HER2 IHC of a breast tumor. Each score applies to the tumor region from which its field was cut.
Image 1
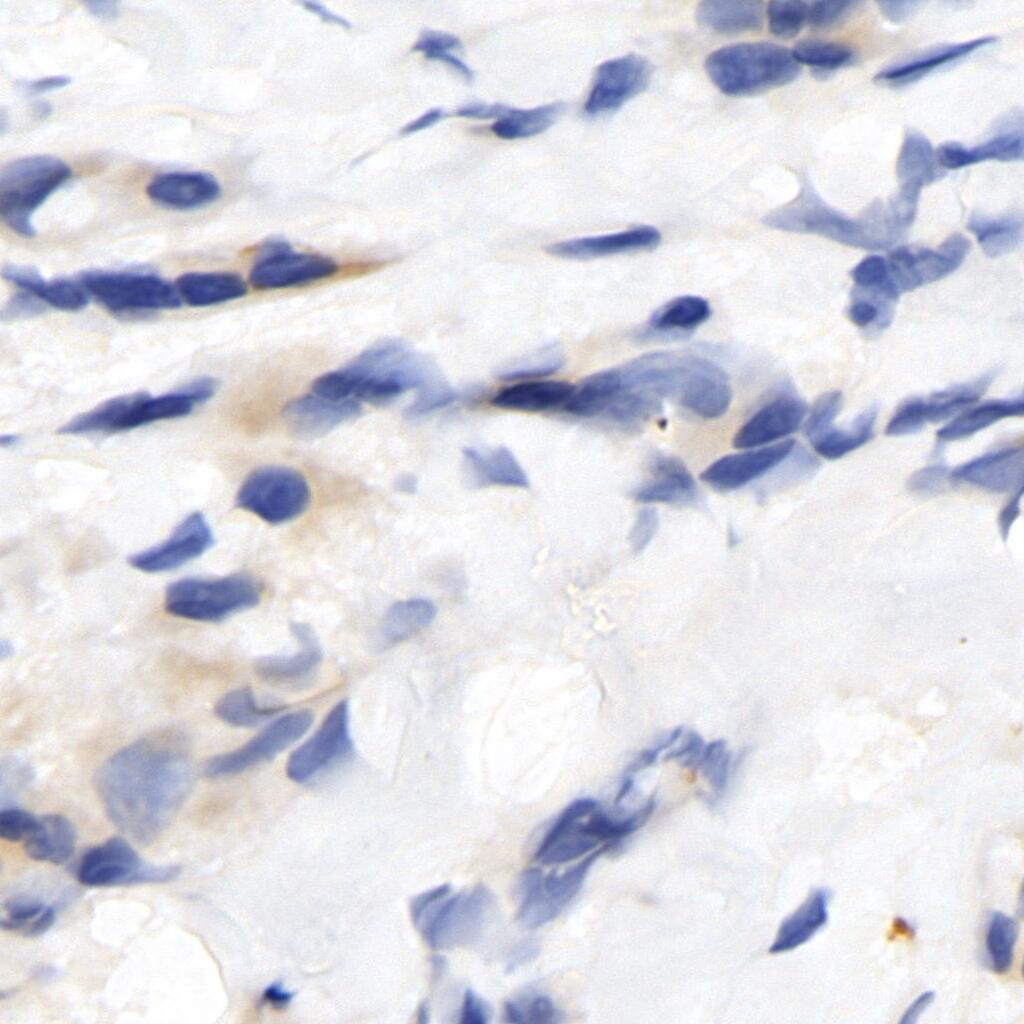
Region's HER2 IHC score: 0
Interpretation: negative
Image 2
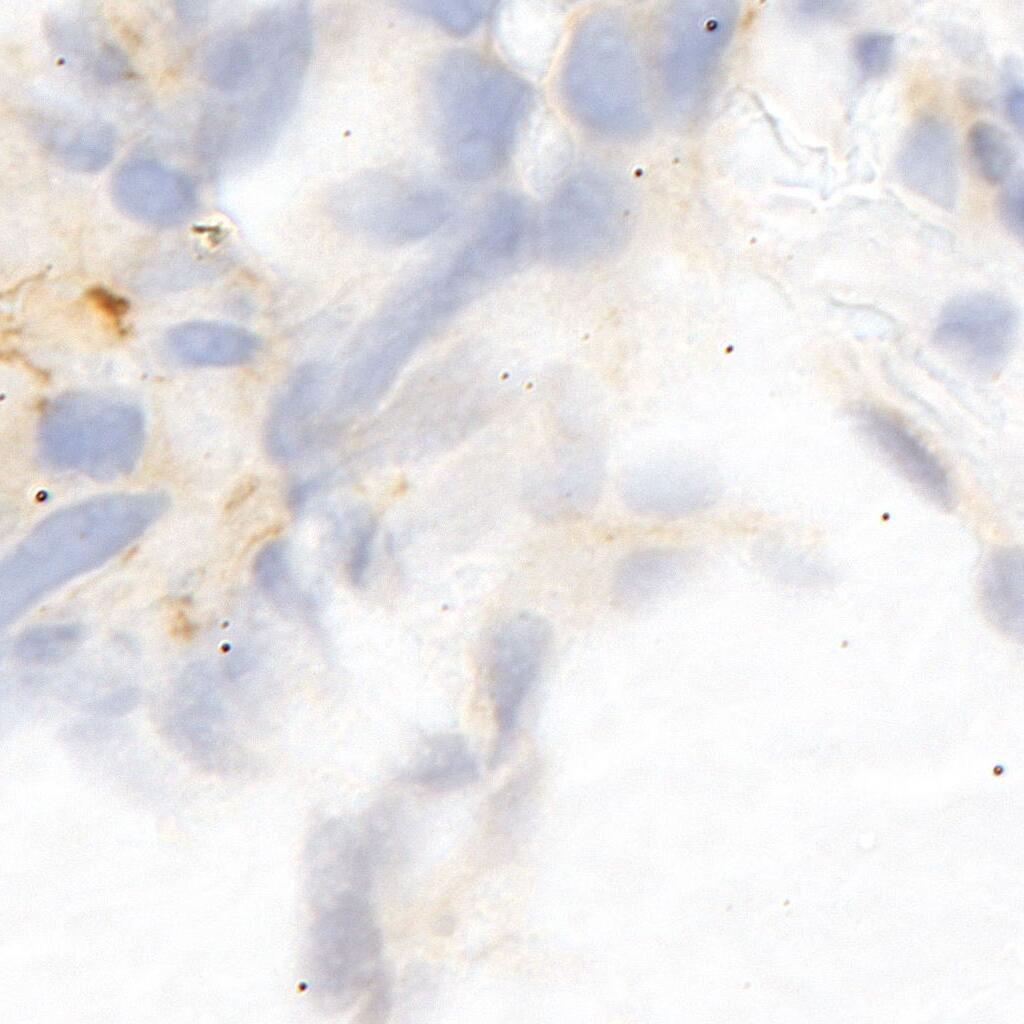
HER2 score of the region: 0
Interpretation: negative
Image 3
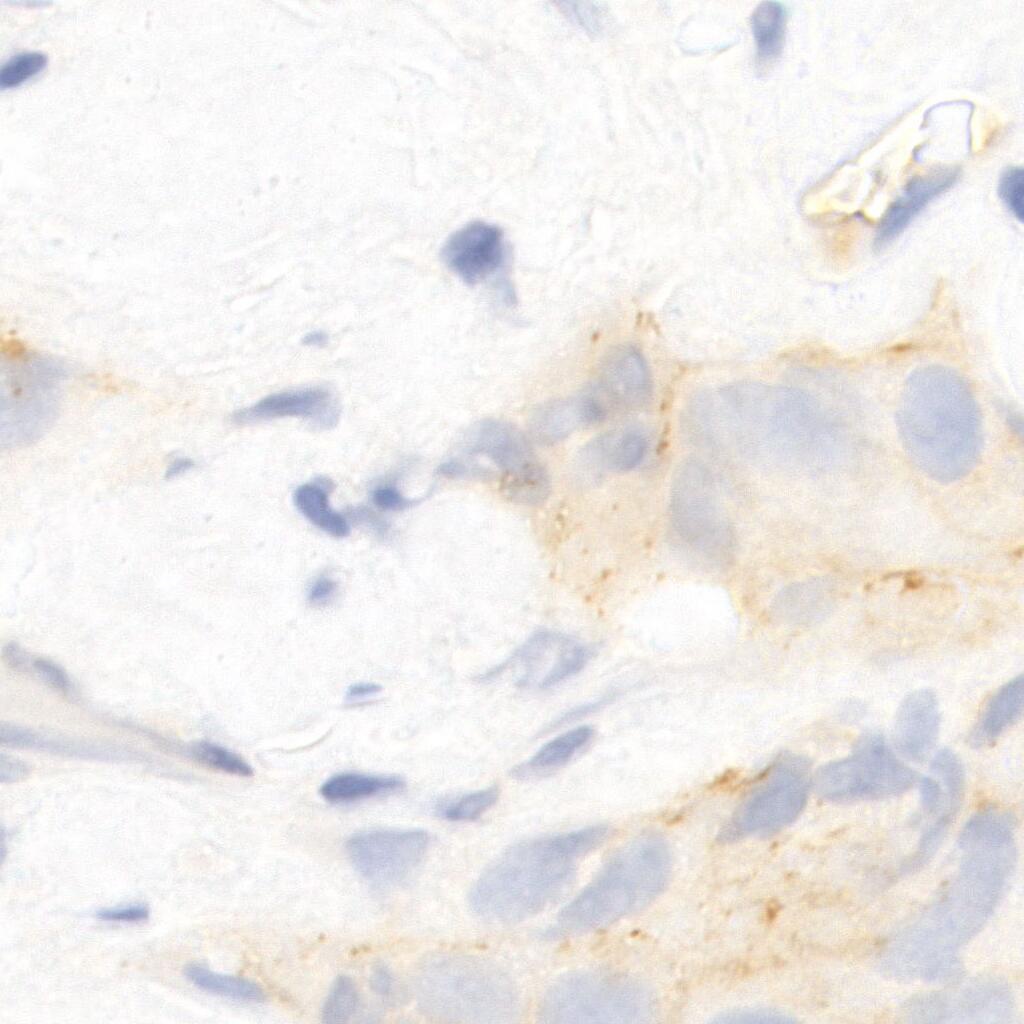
Region's HER2 IHC score: 1+
Interpretation: negative
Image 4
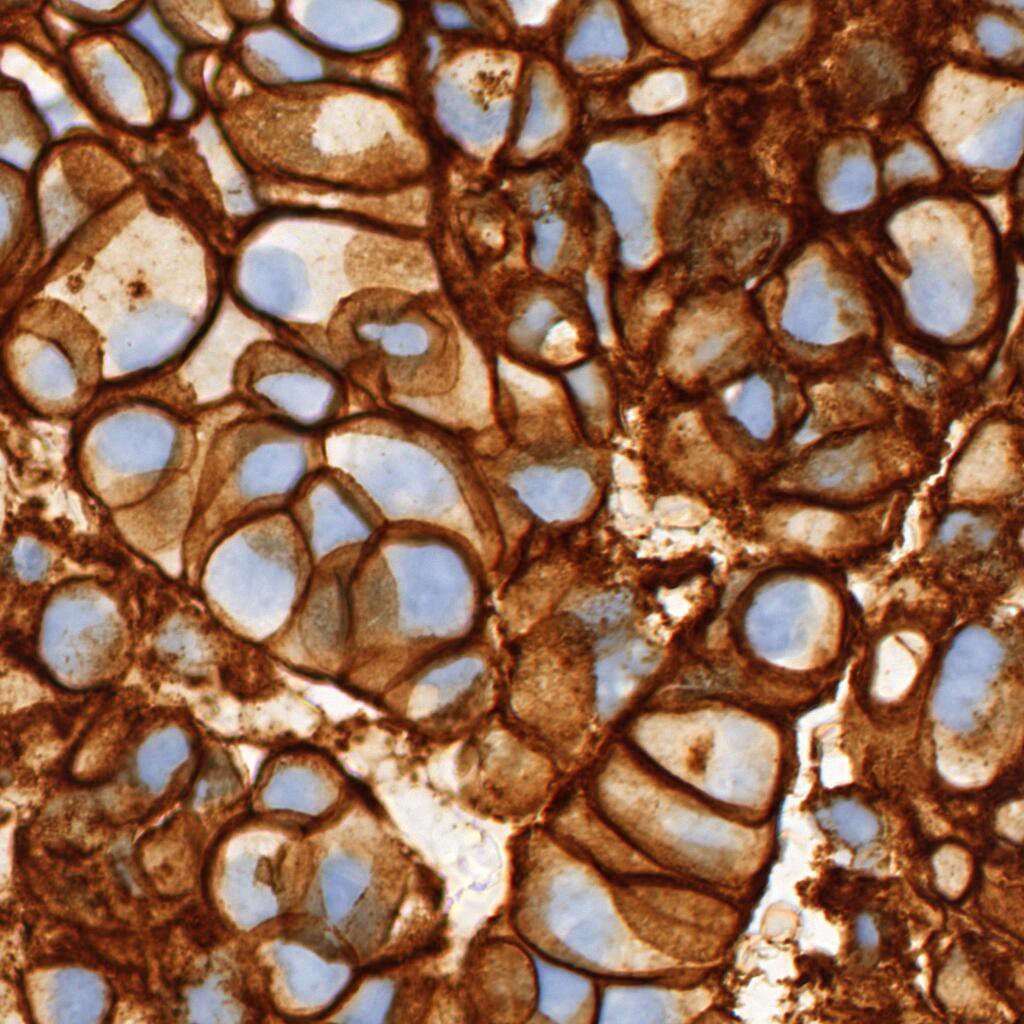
HER2 score of the region: 3+
Interpretation: positive